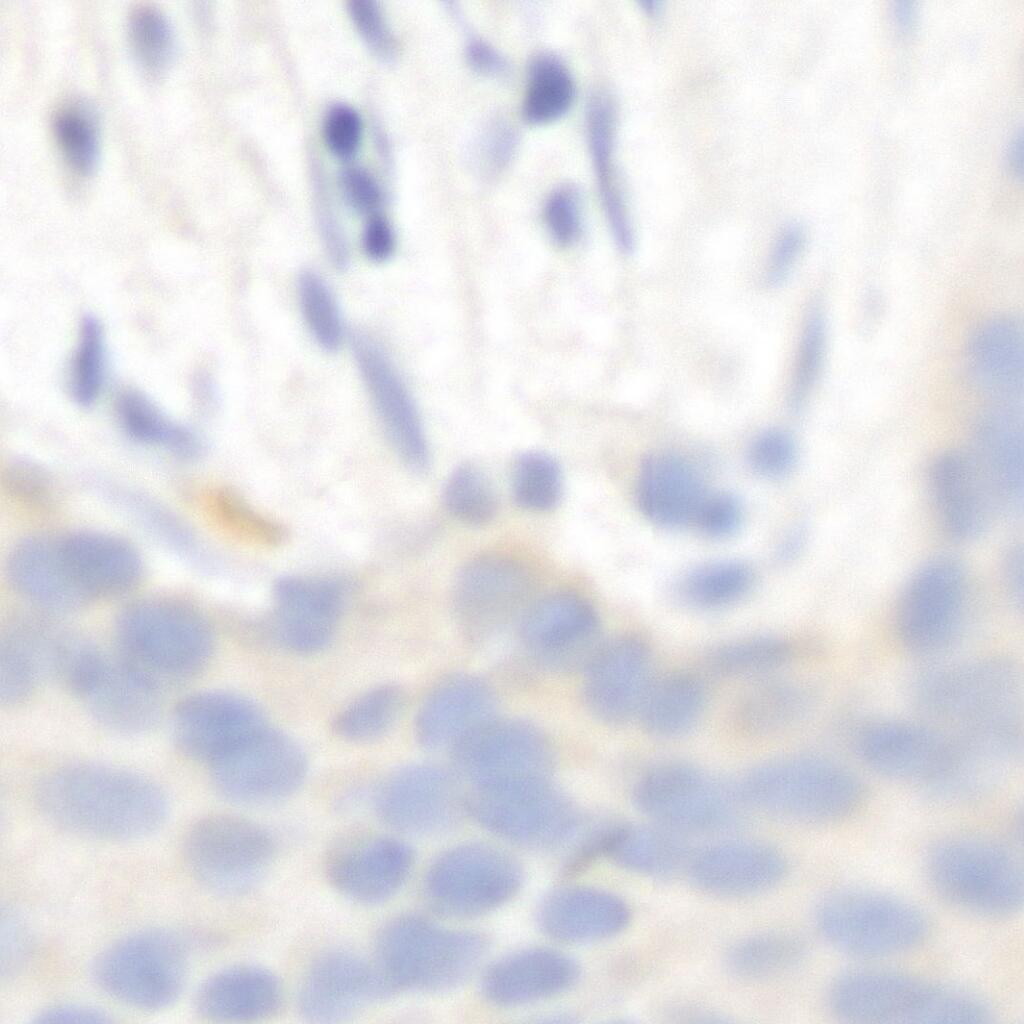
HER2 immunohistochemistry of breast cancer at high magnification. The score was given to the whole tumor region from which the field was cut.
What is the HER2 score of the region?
Region's HER2 IHC score: 0 (negative).